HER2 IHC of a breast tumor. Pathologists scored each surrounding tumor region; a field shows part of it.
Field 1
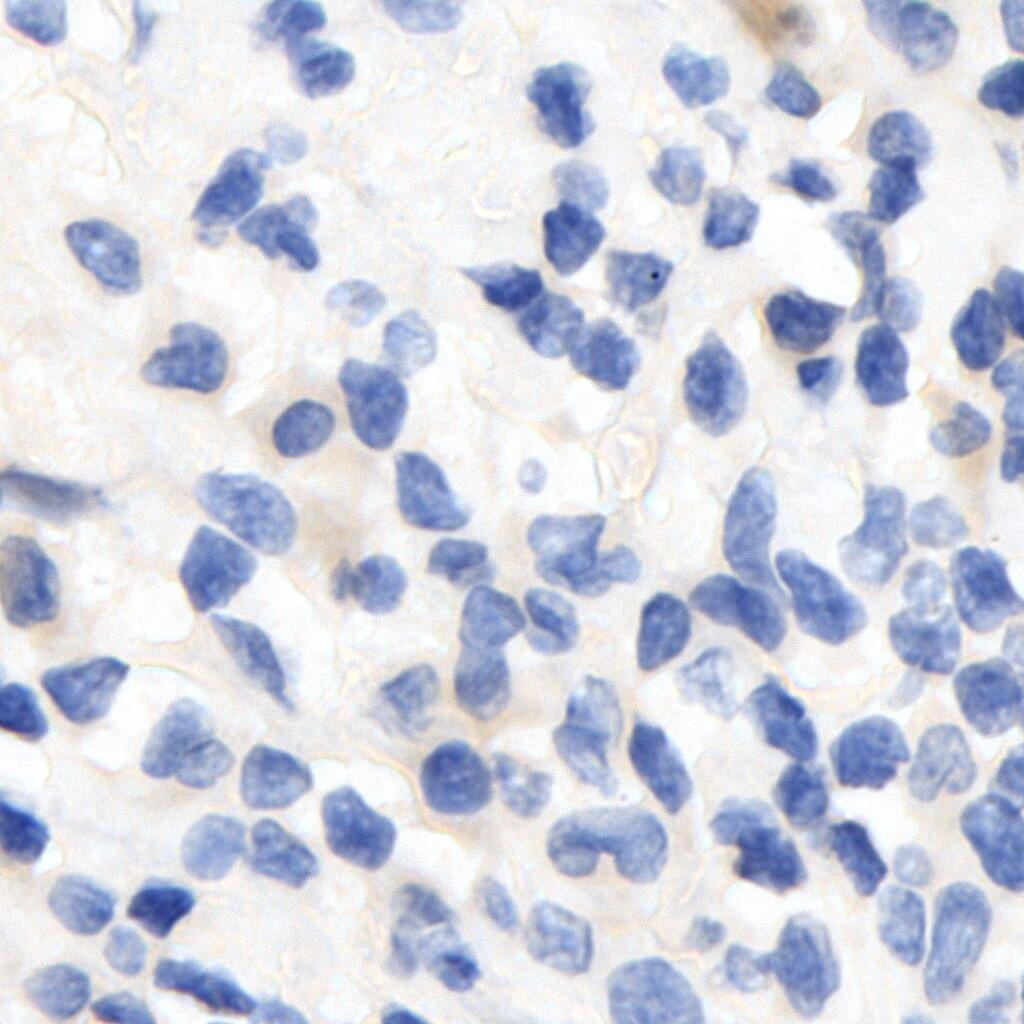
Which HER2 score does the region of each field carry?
HER2 score of the region: 0 (negative).
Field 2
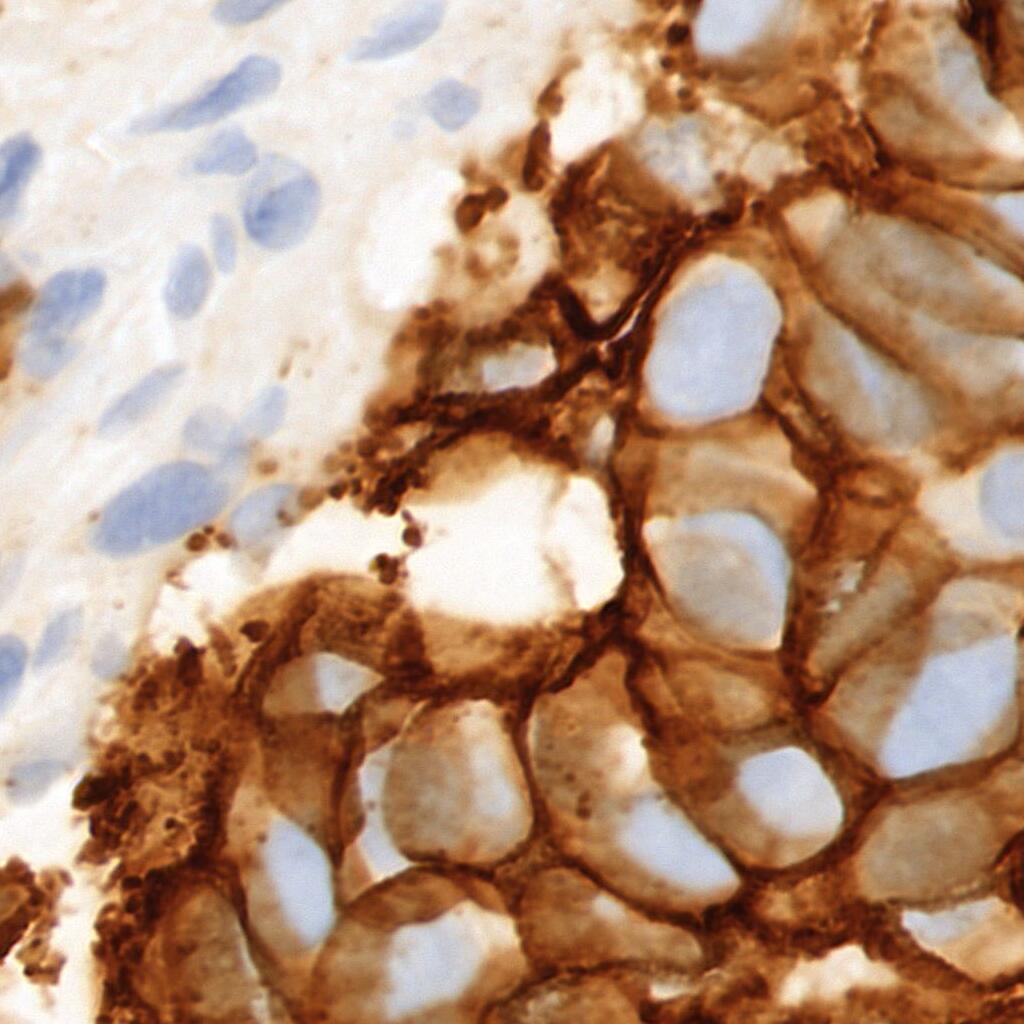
Region's HER2 IHC score: 3+, positive.